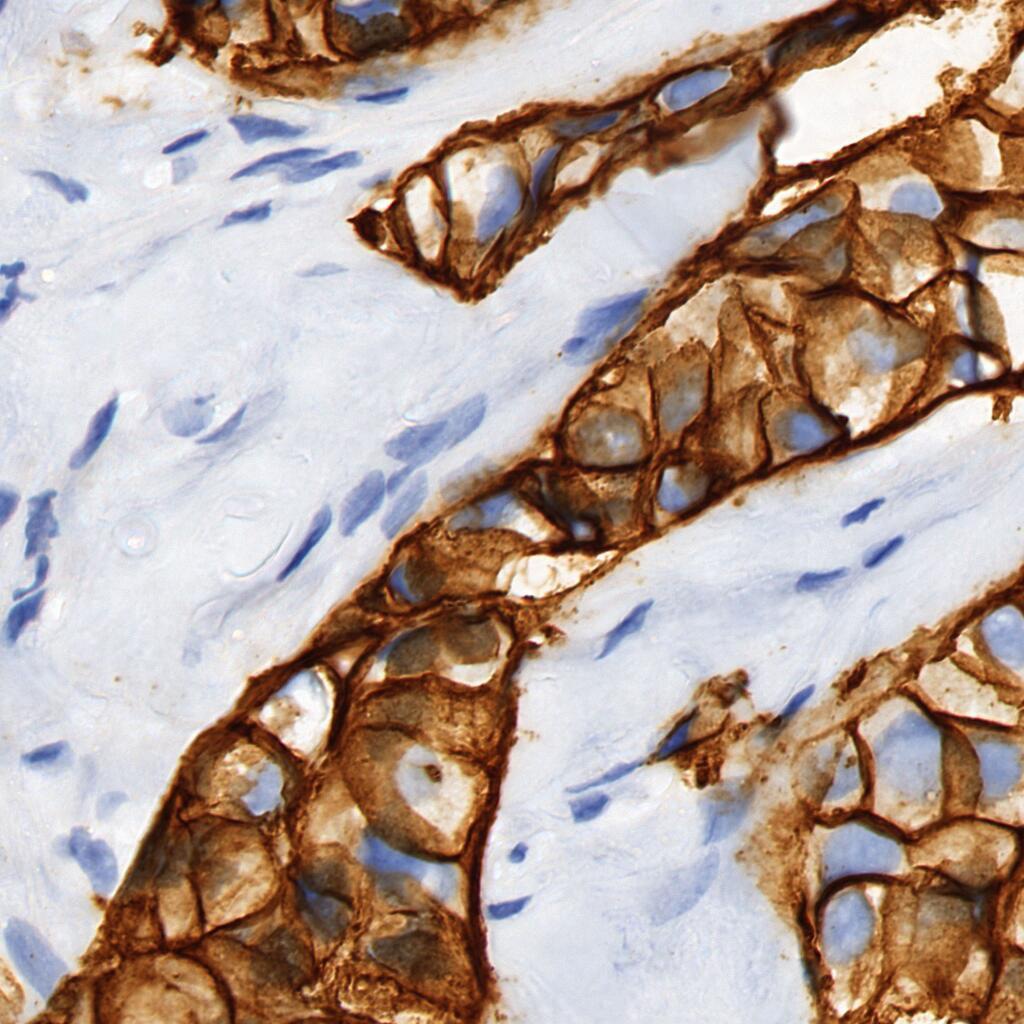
Immunostain for HER2 (ERBB2) on breast carcinoma, high-power view.
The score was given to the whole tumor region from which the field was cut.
HER2 score of the region: 3+, positive.